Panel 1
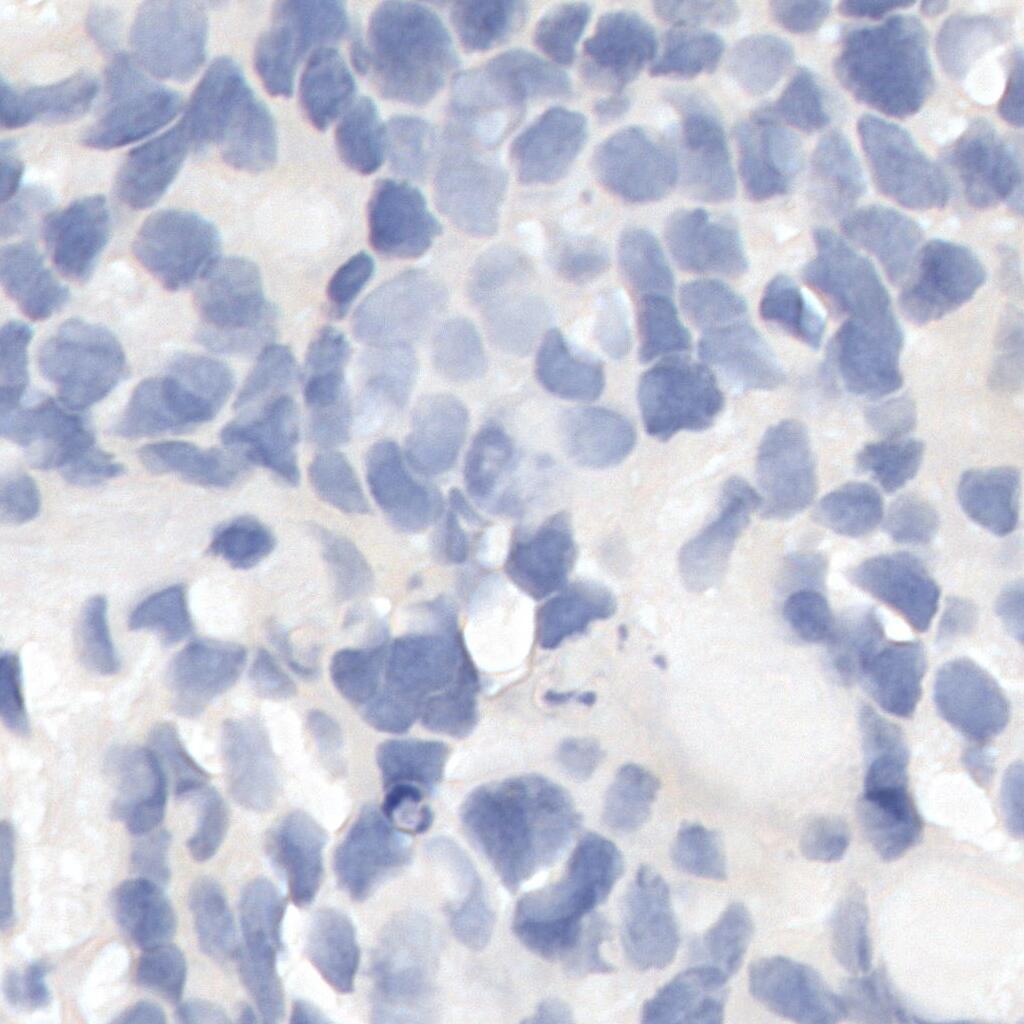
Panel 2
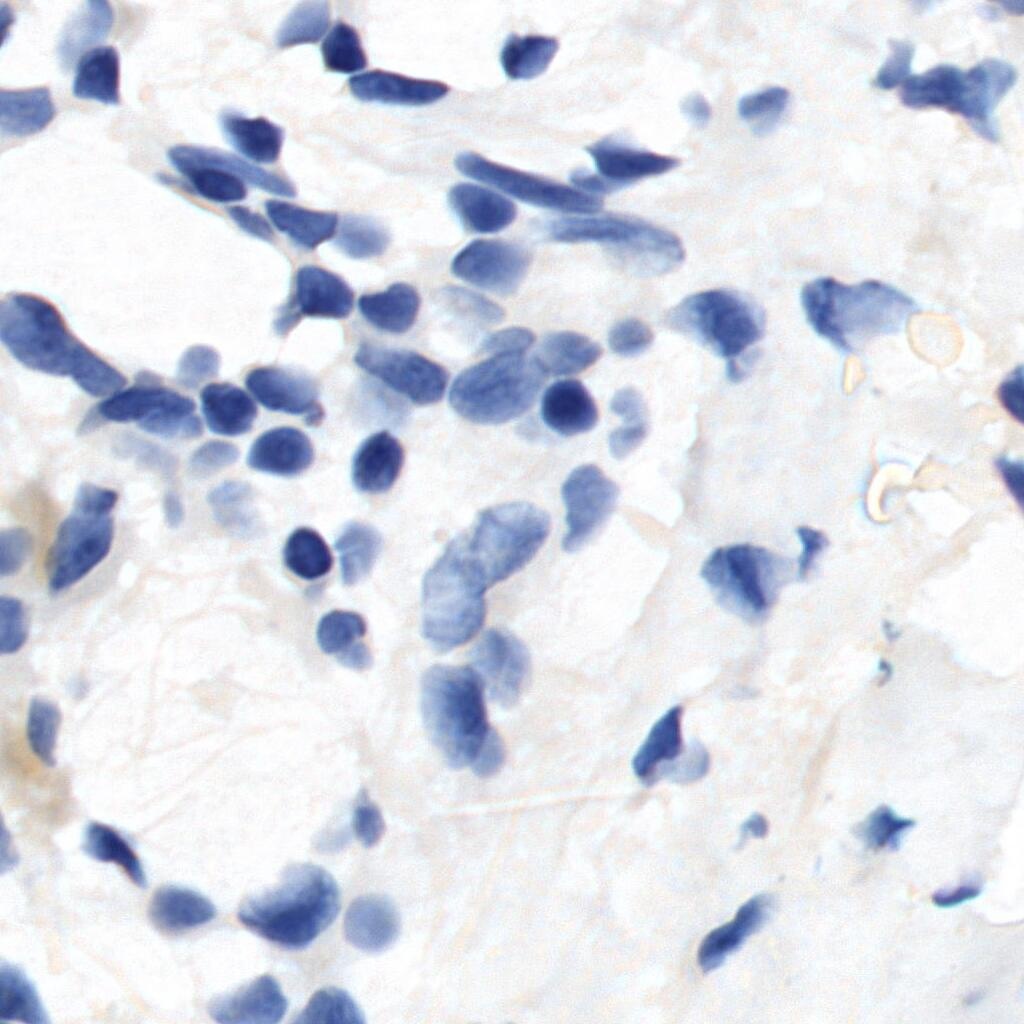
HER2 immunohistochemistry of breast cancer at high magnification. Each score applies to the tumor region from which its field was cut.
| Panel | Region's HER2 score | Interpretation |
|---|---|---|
| 1 | 0 | negative |
| 2 | 0 | negative |